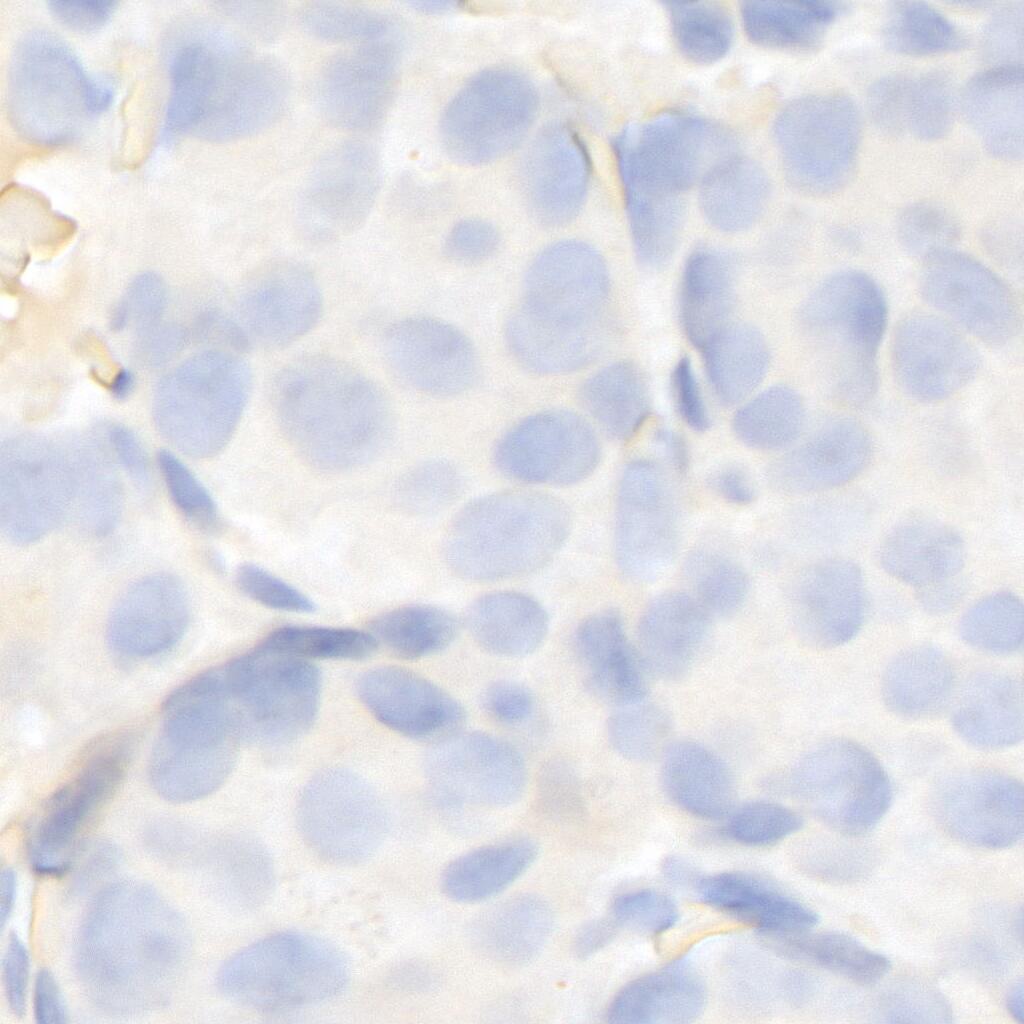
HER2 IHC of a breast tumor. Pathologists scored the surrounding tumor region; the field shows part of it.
IHC score of the tumor region: 0
Interpretation: negative